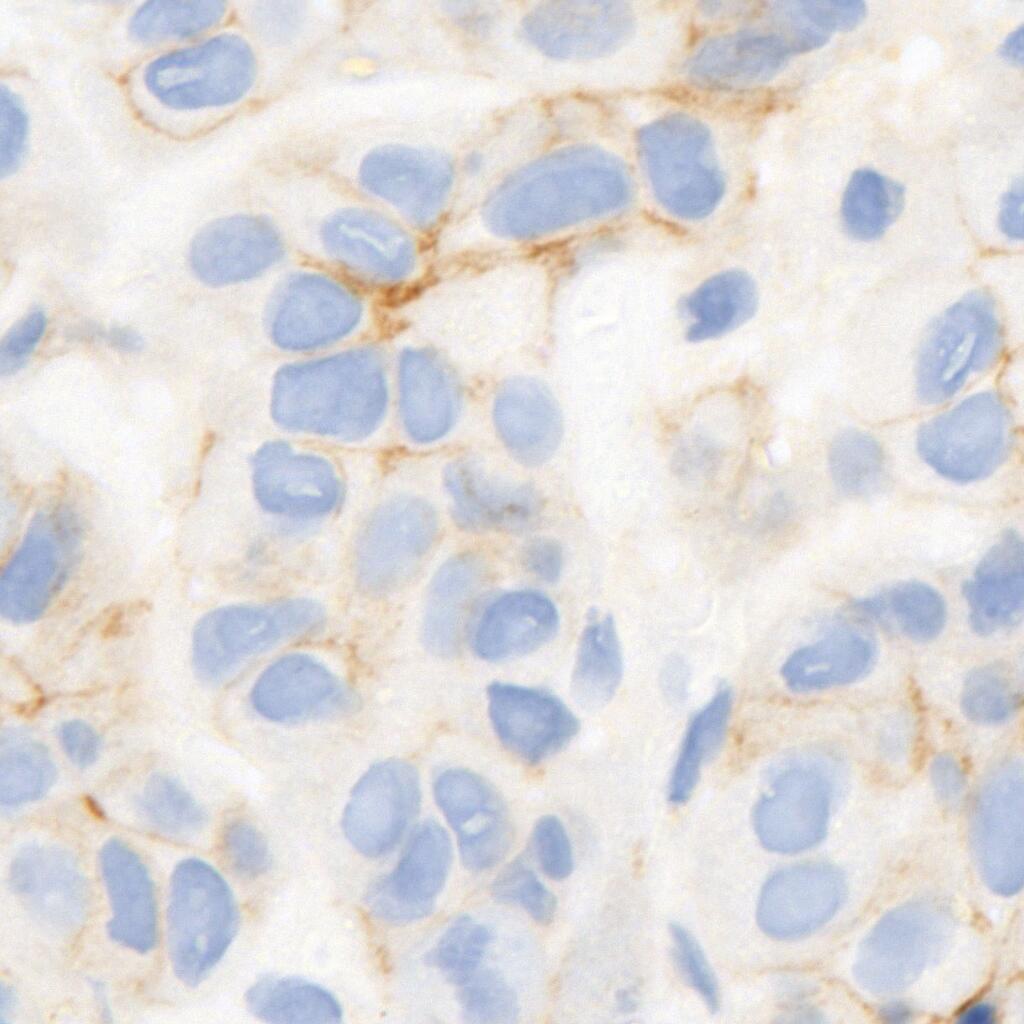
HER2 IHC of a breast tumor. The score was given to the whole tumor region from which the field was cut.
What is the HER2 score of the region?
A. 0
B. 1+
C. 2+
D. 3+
B. 1+